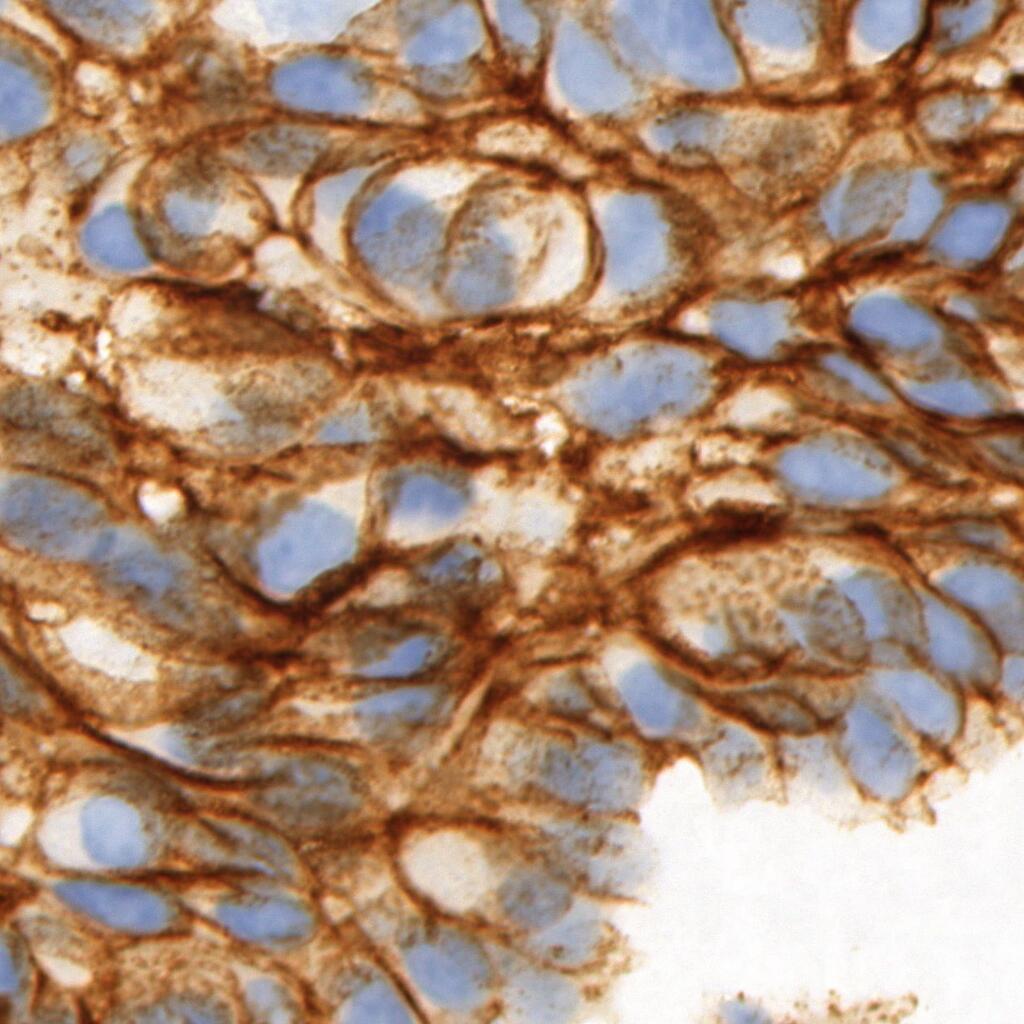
HER2 IHC of a breast tumor.
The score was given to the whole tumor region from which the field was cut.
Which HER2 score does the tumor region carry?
IHC score of the tumor region: 3+, positive.